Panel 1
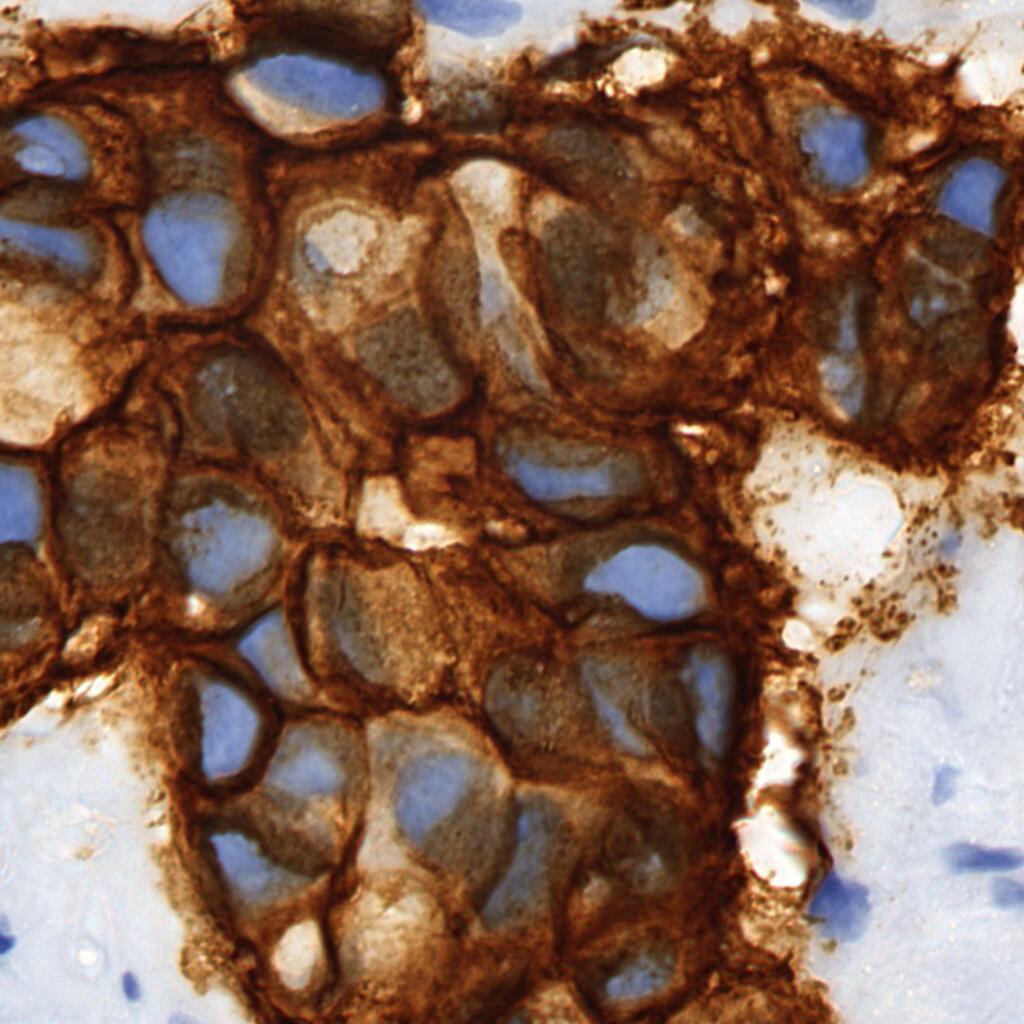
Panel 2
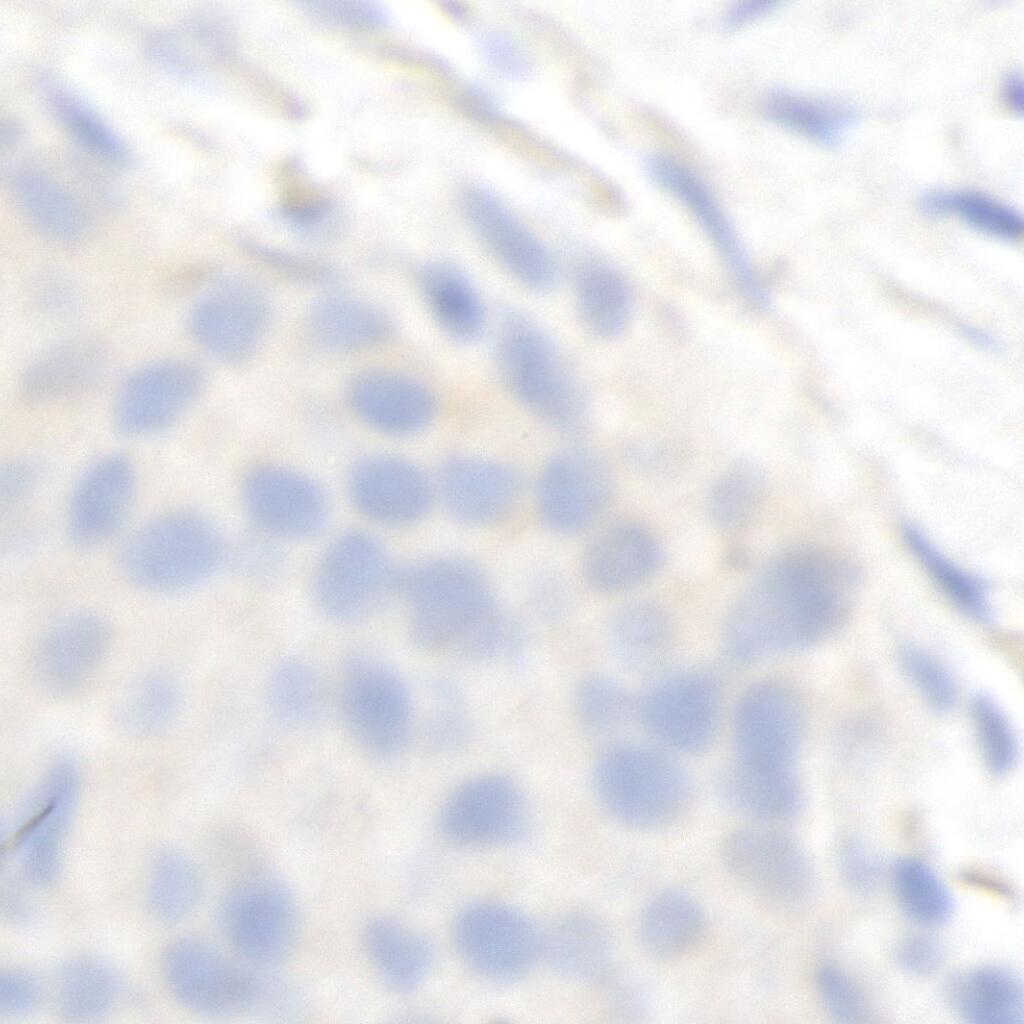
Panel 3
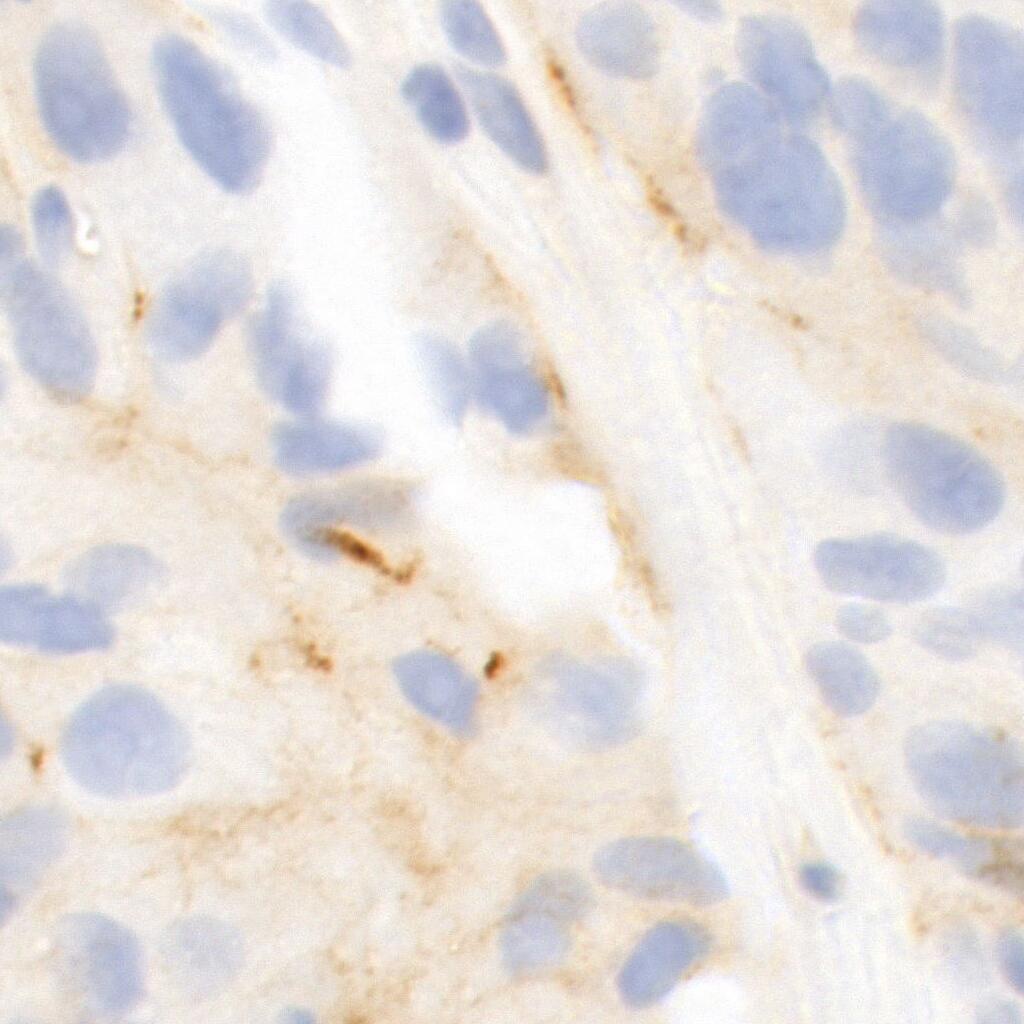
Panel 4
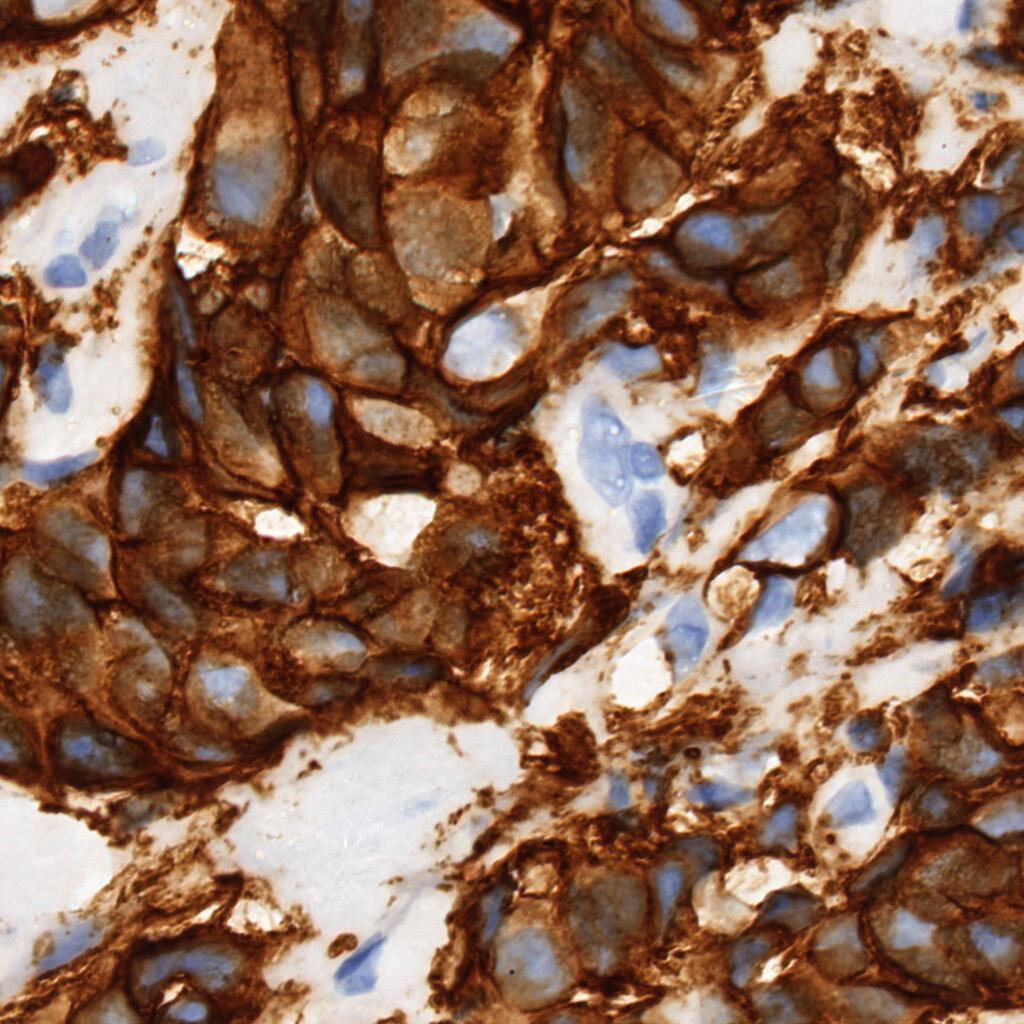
HER2 IHC of a breast tumor.
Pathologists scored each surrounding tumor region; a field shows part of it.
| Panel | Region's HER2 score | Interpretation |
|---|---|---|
| 1 | 3+ | positive |
| 2 | 0 | negative |
| 3 | 1+ | negative |
| 4 | 3+ | positive |